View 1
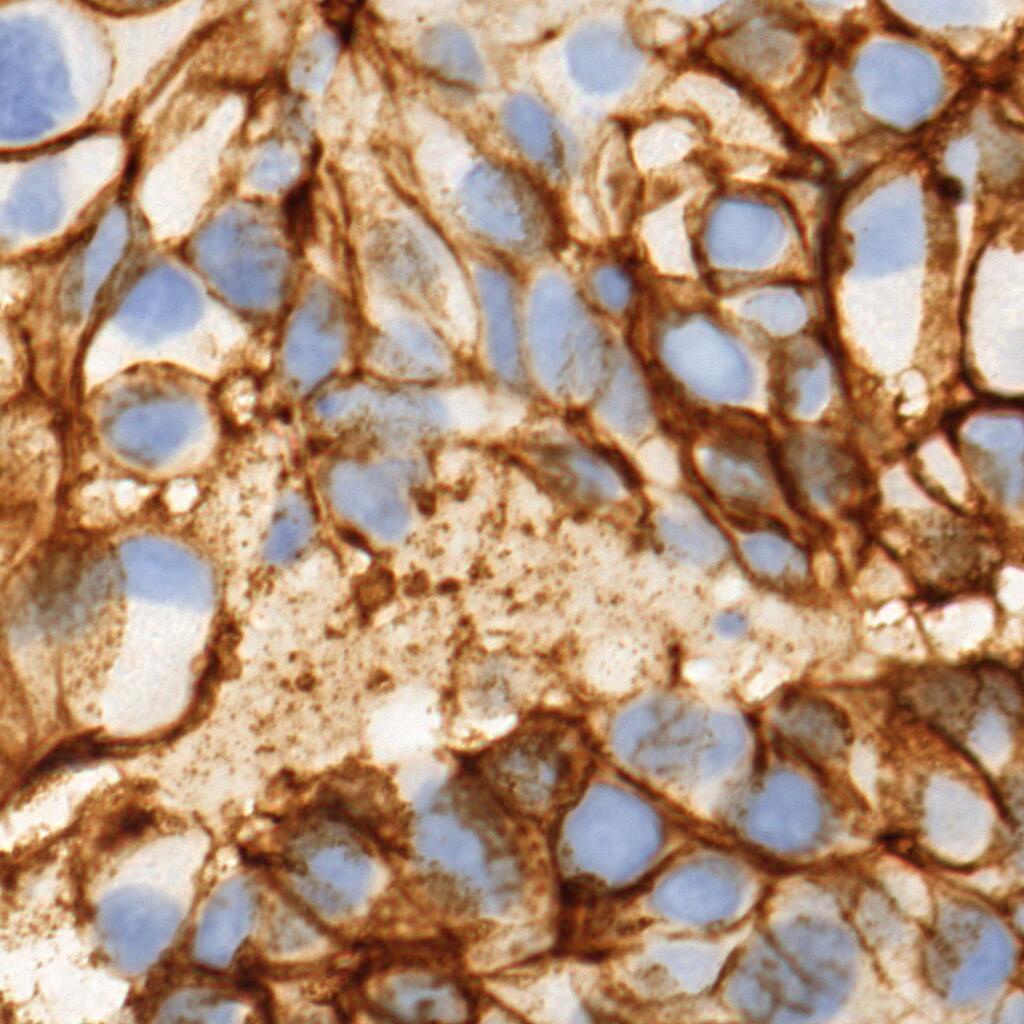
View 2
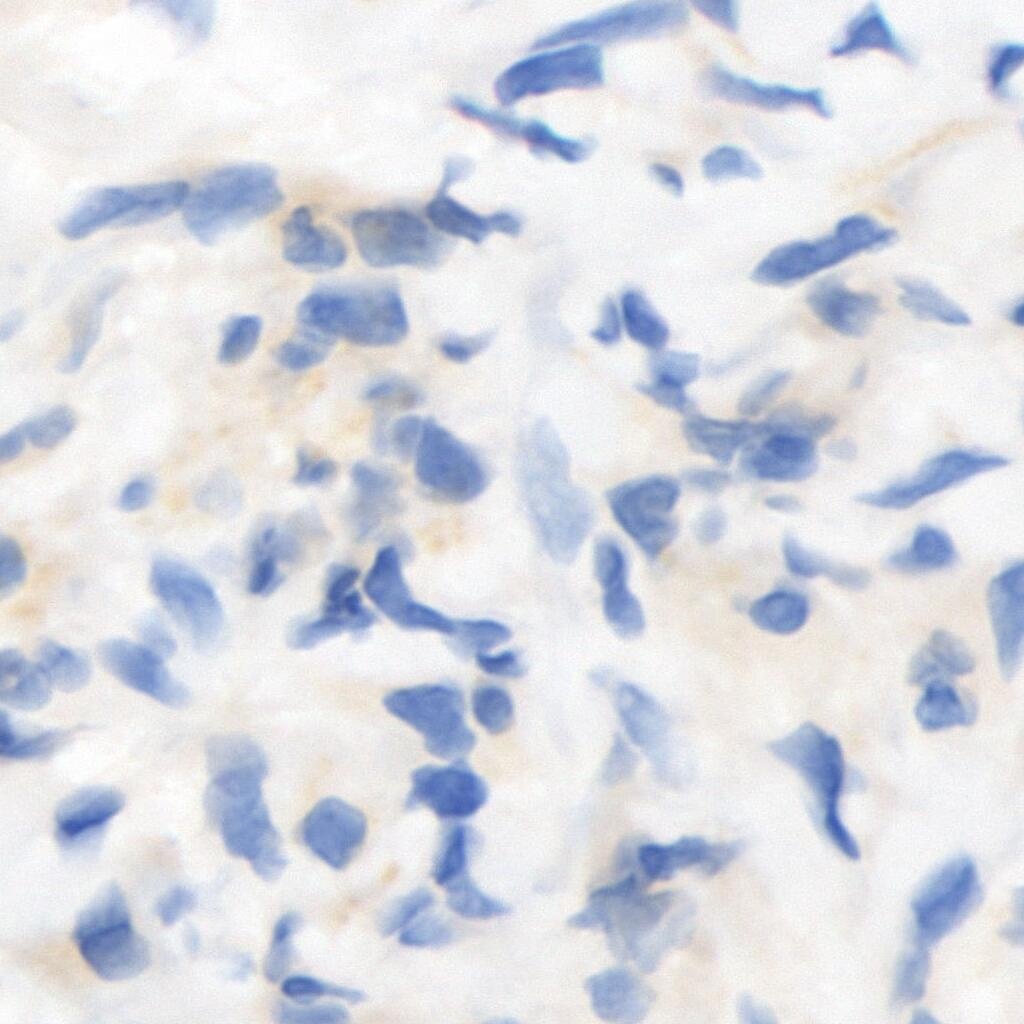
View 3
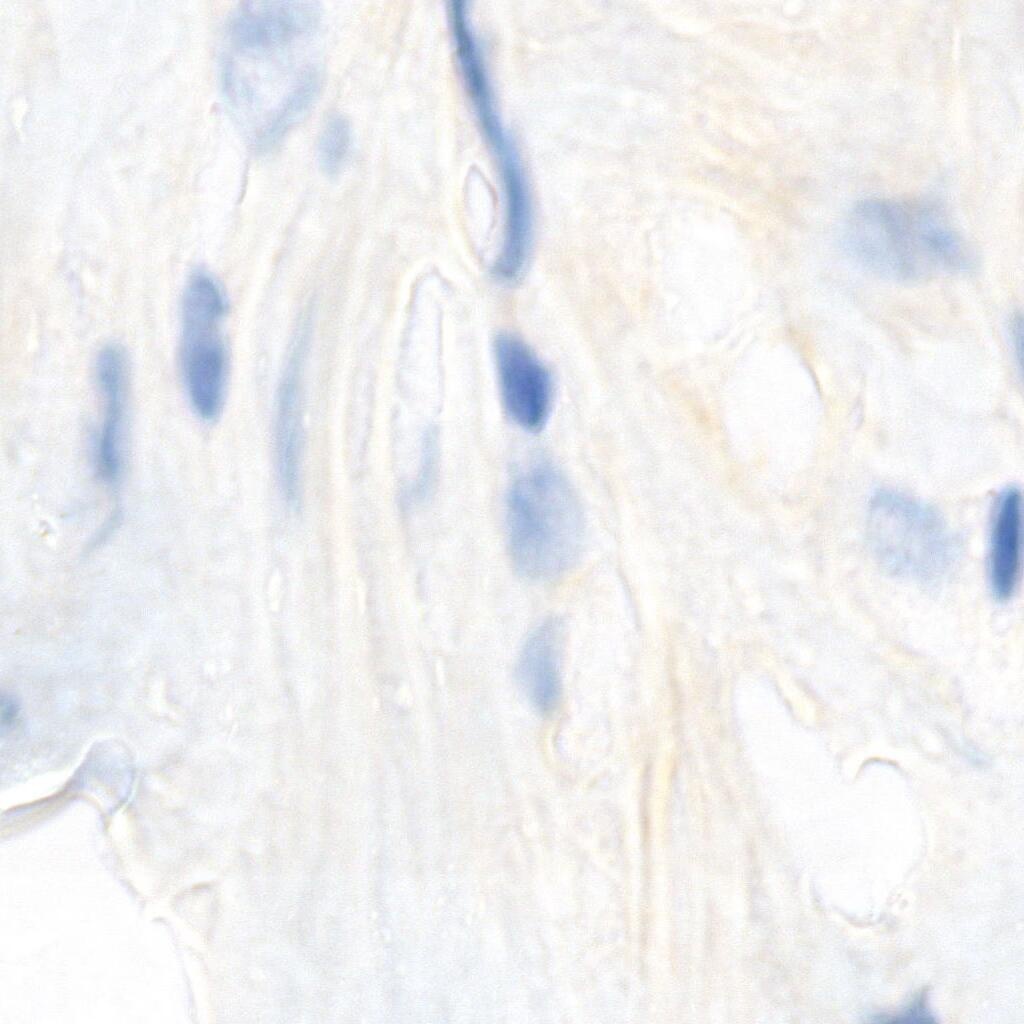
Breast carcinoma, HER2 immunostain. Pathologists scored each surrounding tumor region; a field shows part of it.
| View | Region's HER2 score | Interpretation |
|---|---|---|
| 1 | 3+ | positive |
| 2 | 0 | negative |
| 3 | 0 | negative |